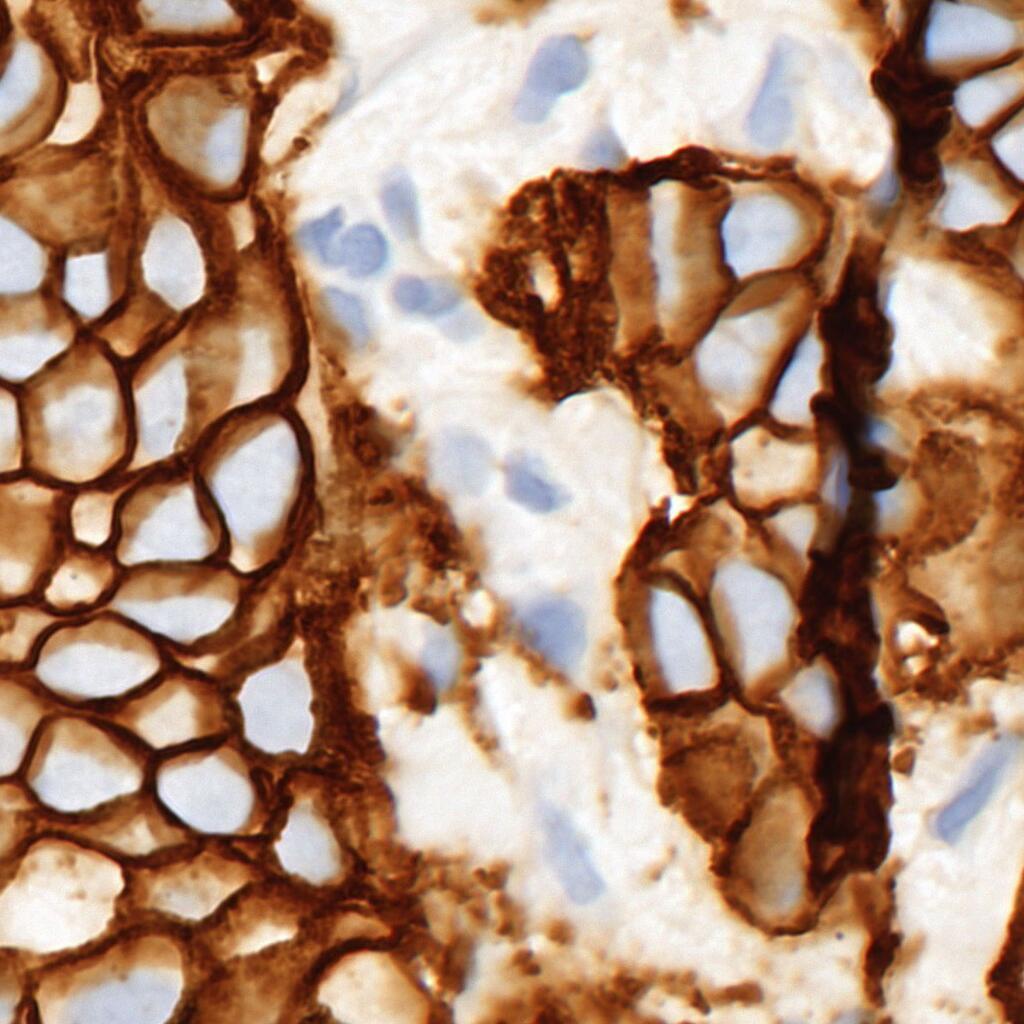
Breast cancer tissue stained for HER2.
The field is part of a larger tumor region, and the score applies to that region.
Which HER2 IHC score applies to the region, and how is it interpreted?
The region scores 3+, a score defined as intense, complete circumferential membrane staining in over 10% of tumor cells. The result is positive. One field does not decide a patient's score, which is read over all tumor cells in the specimen.